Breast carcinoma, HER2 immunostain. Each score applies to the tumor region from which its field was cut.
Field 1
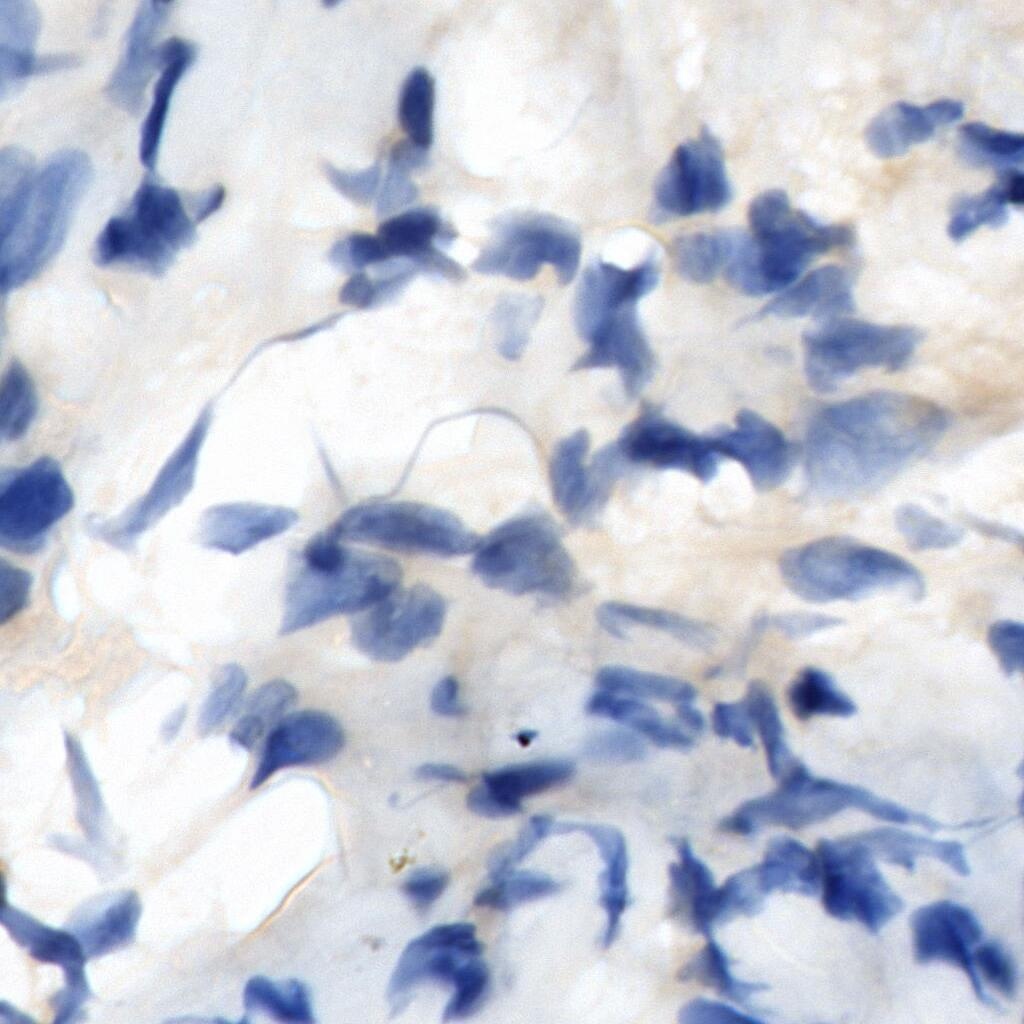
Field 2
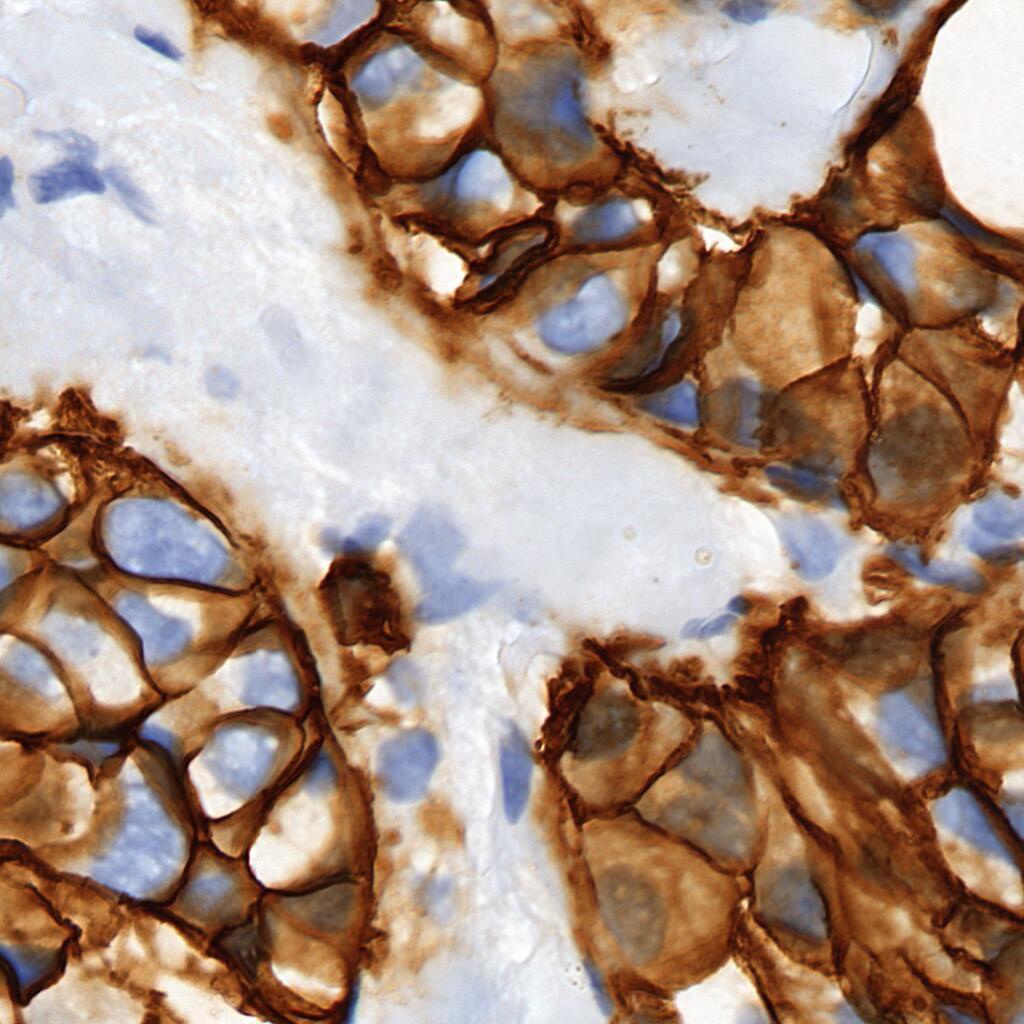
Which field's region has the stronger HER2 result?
The region of Field 2 (3+) scores higher than the region of Field 1 (0).
Field 1: negative.
Field 2: positive.